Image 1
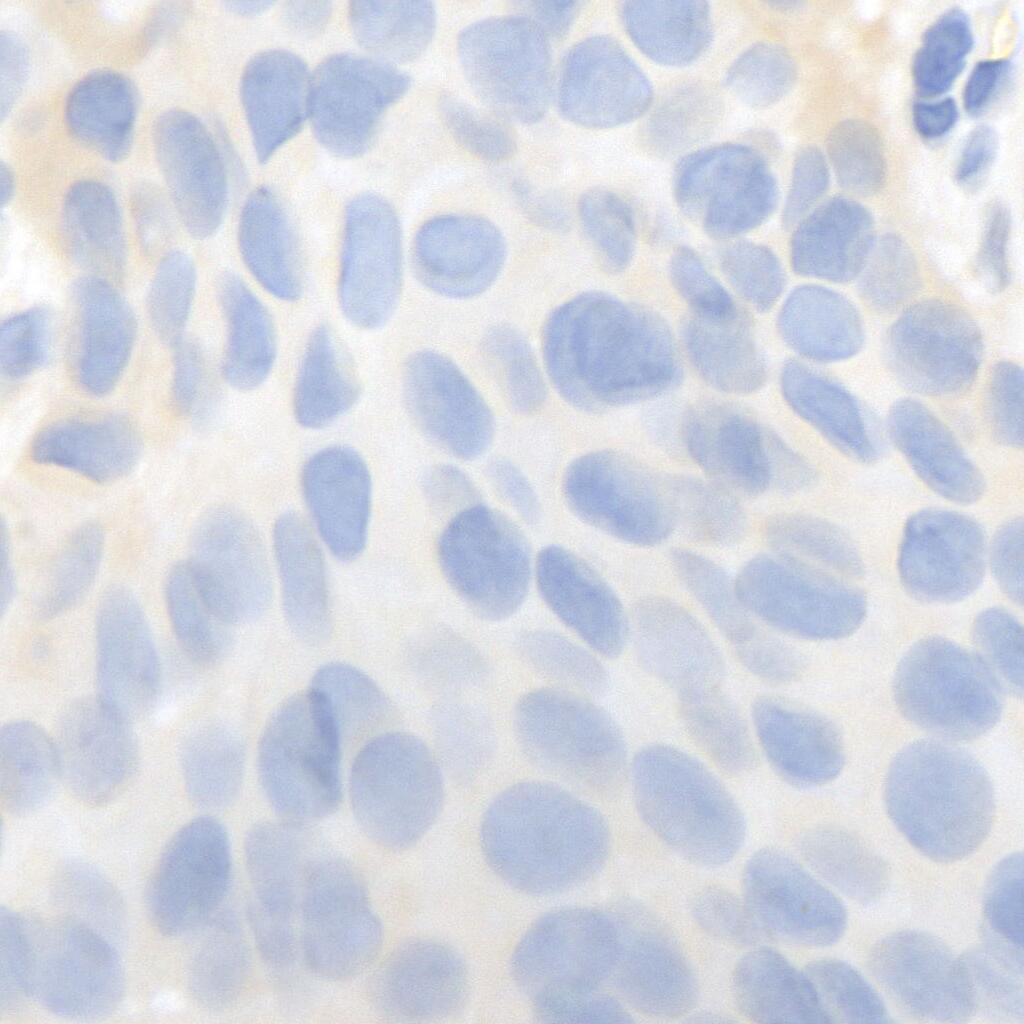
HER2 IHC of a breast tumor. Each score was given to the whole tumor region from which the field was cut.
The region scores 0, which is negative. One field does not decide a patient's score, which is read over all tumor cells in the specimen.
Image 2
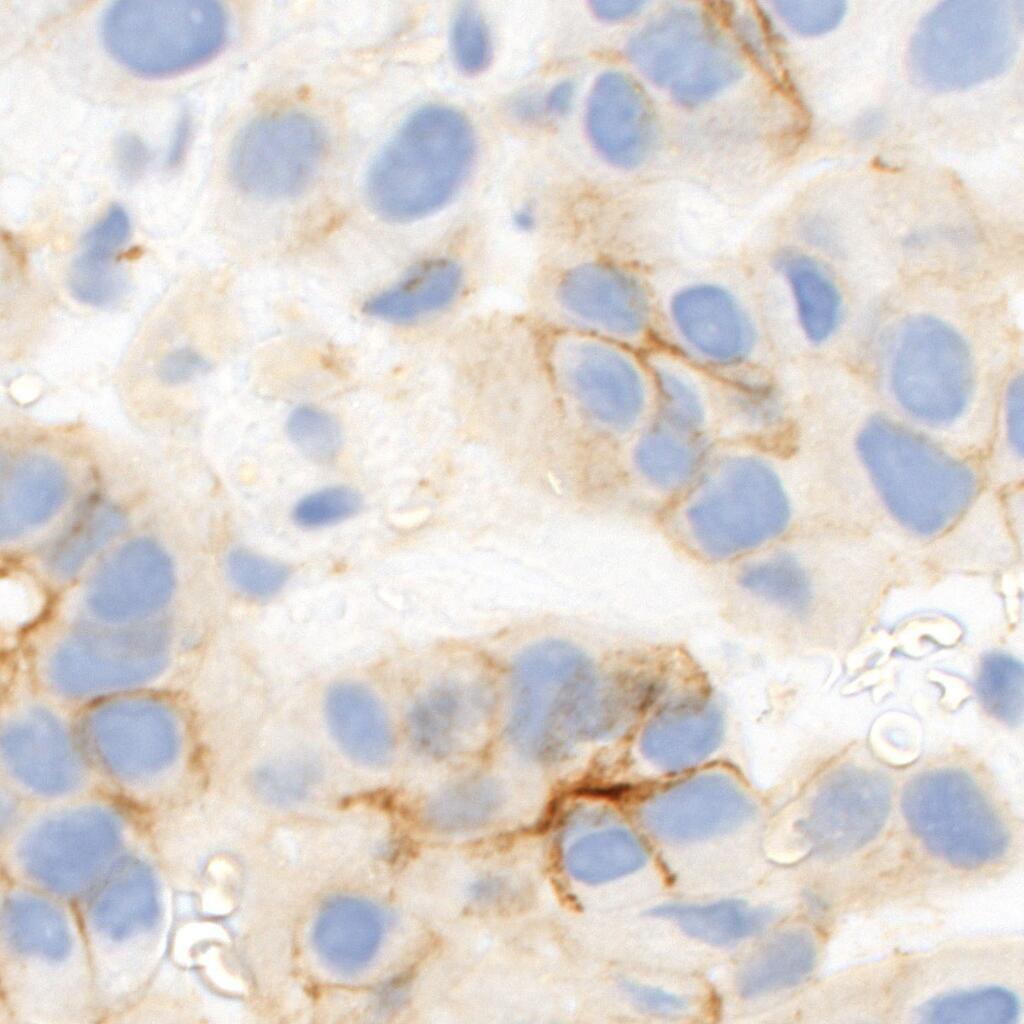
The region is negative for HER2 by immunohistochemistry (score 1+).
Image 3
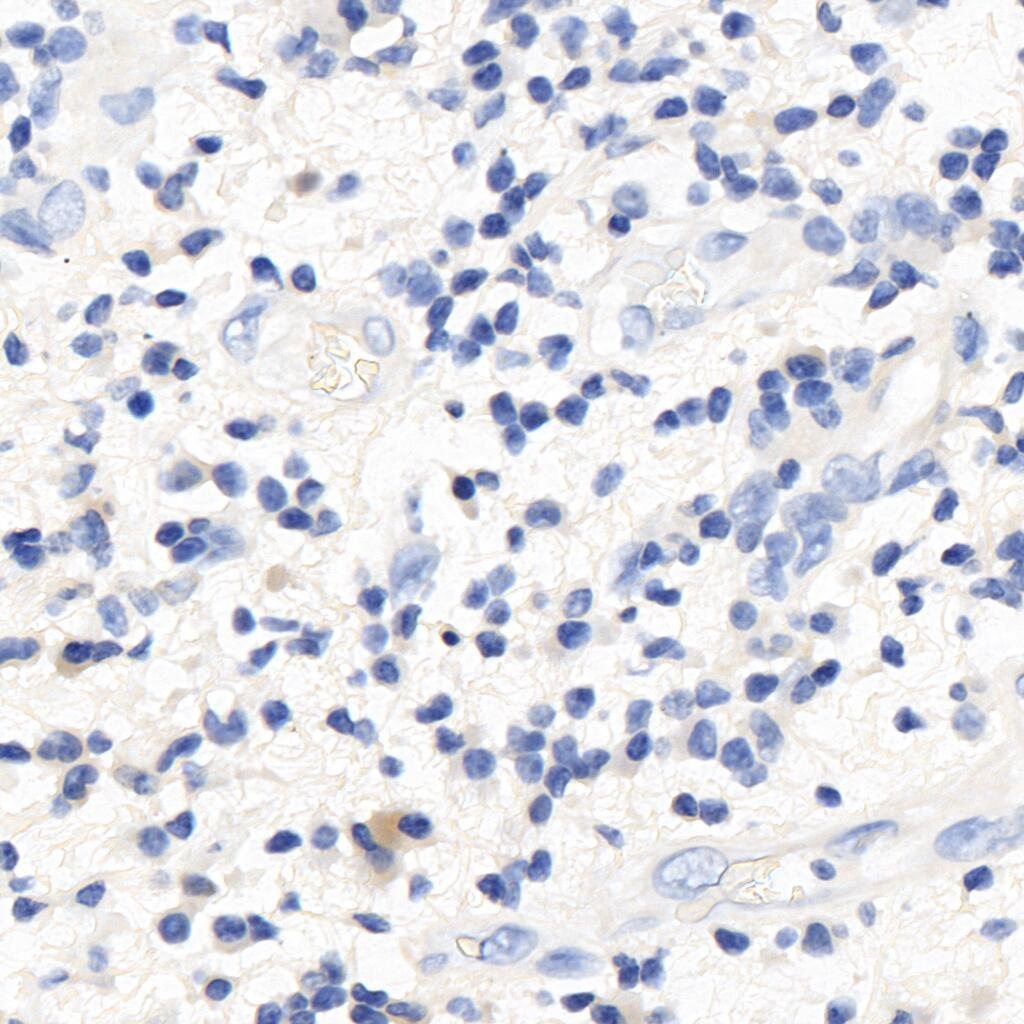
HER2 score of the region: 0, negative.
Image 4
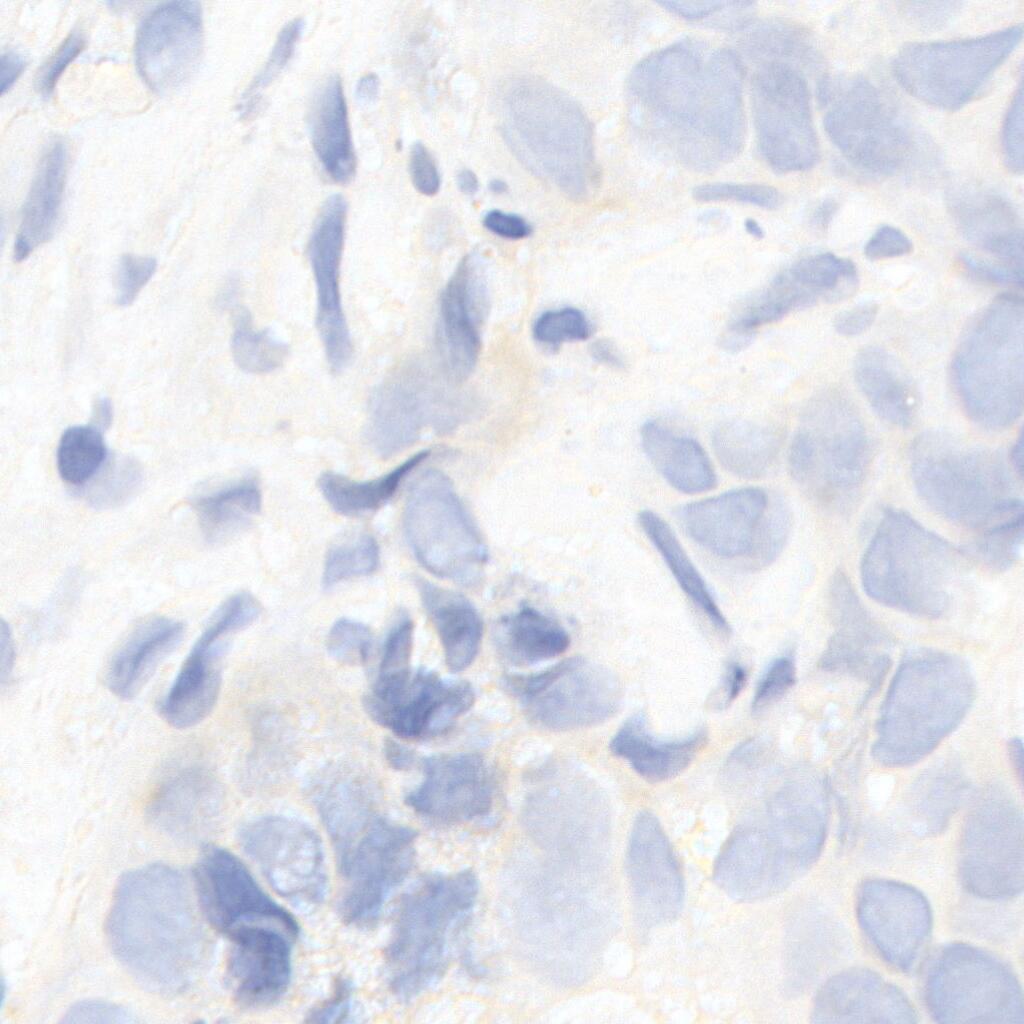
The region scores 0, which is negative.